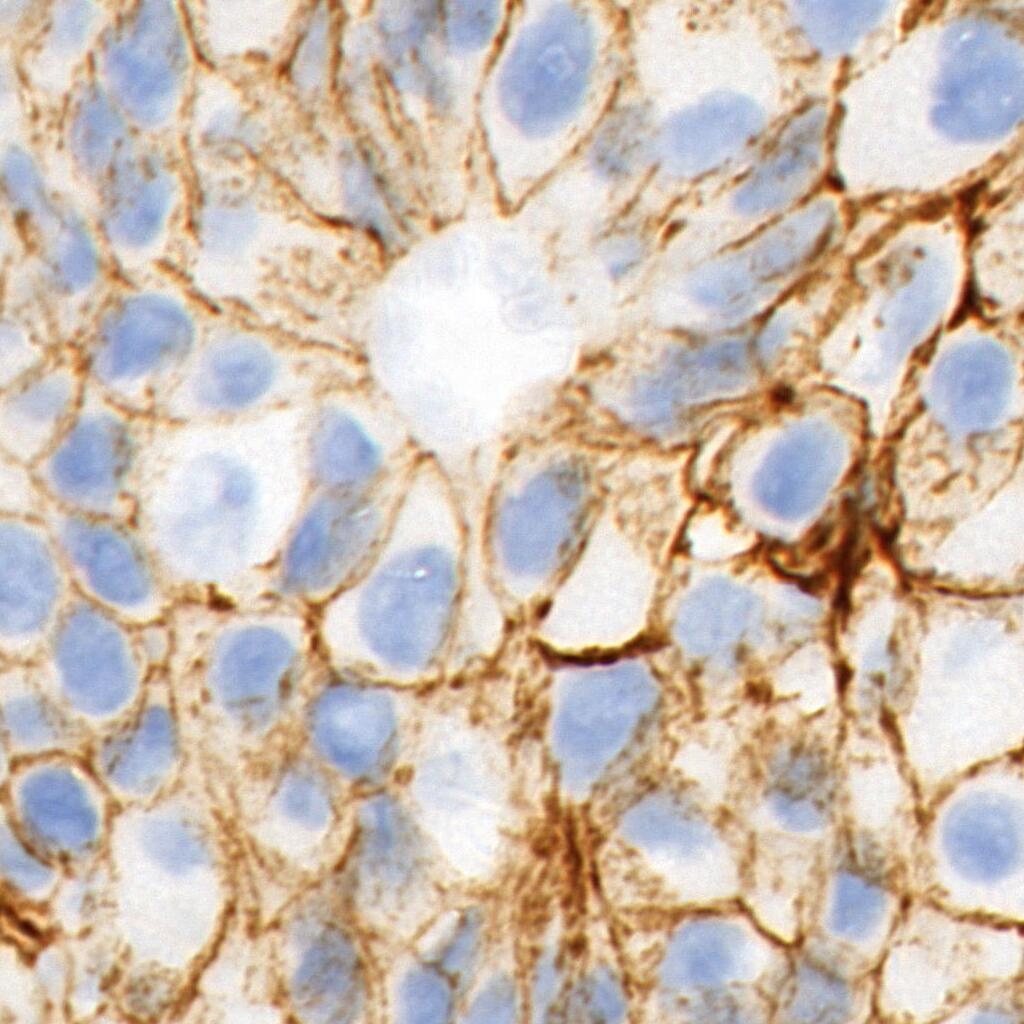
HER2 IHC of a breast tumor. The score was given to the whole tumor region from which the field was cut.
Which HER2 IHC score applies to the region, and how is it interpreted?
IHC score of the tumor region: 2+ (equivocal). One field does not decide a patient's score, which is read over all tumor cells in the specimen.